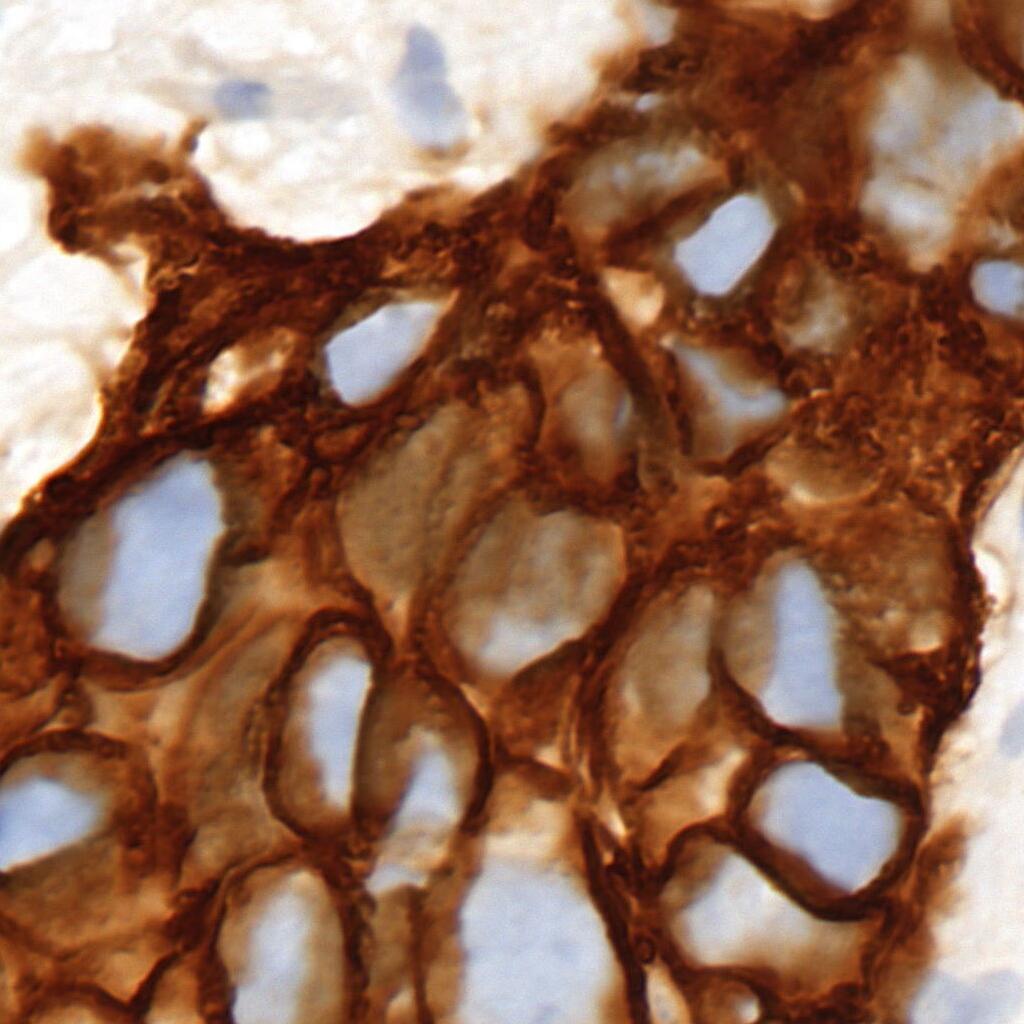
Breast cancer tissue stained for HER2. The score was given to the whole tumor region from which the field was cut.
The region is positive for HER2 by immunohistochemistry (score 3+).